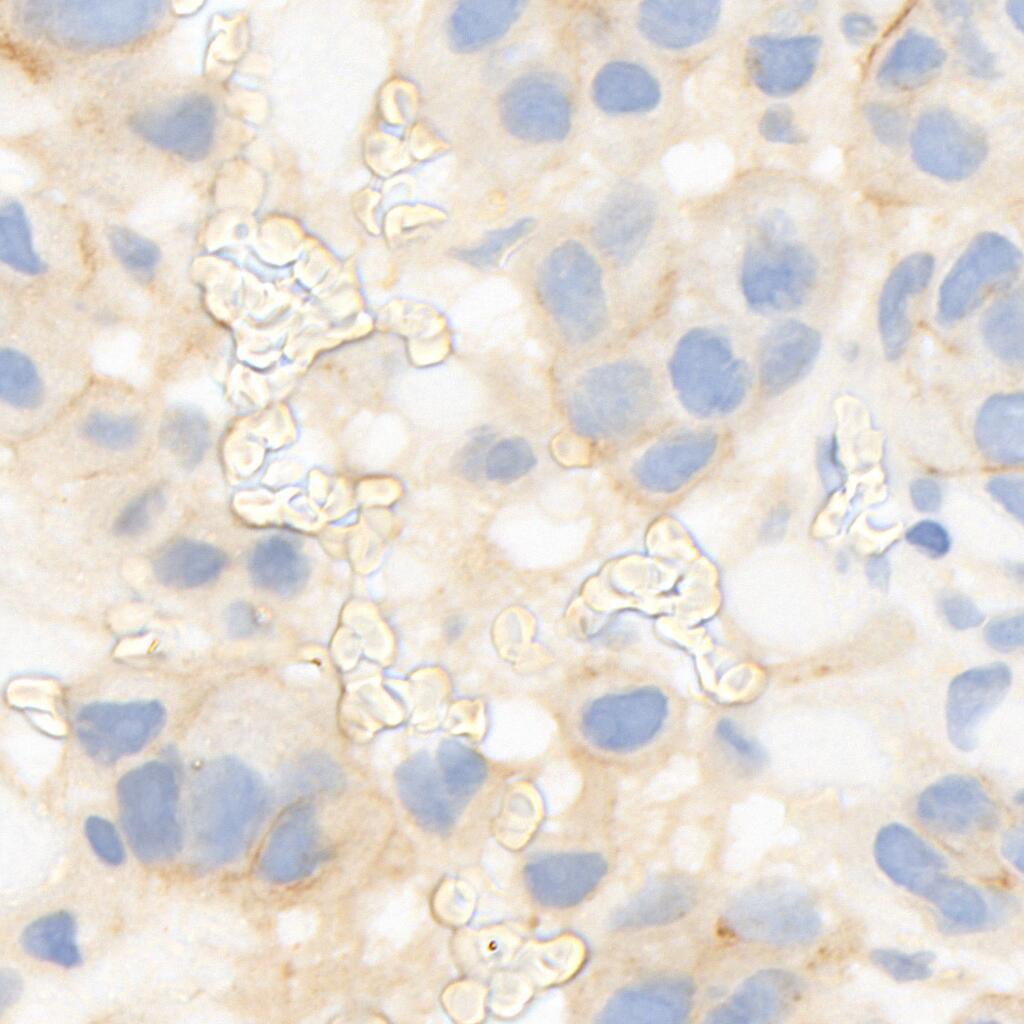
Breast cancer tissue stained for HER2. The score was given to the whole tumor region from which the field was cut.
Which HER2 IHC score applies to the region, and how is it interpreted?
IHC score of the tumor region: 1+, negative.